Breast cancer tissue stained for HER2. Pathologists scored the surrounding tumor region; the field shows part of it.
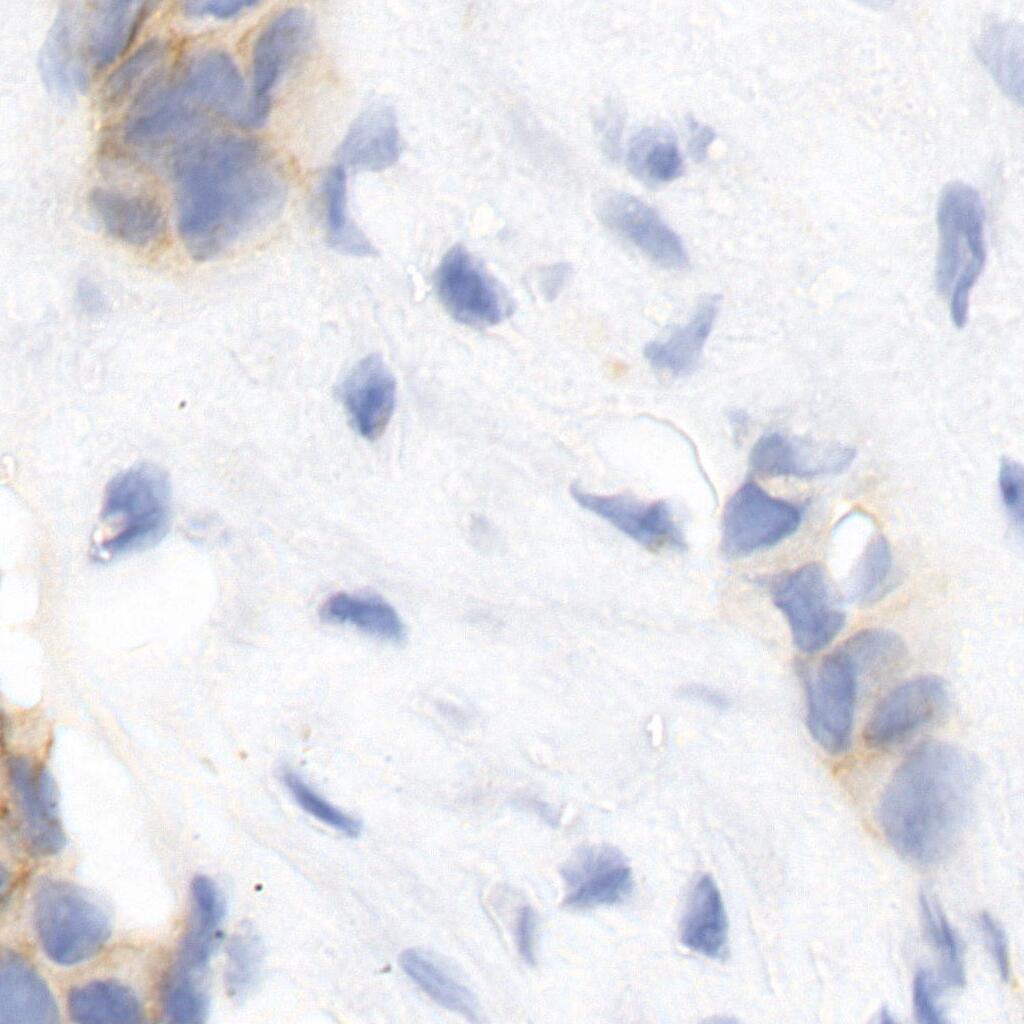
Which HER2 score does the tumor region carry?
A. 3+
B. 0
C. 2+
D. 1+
D. 1+